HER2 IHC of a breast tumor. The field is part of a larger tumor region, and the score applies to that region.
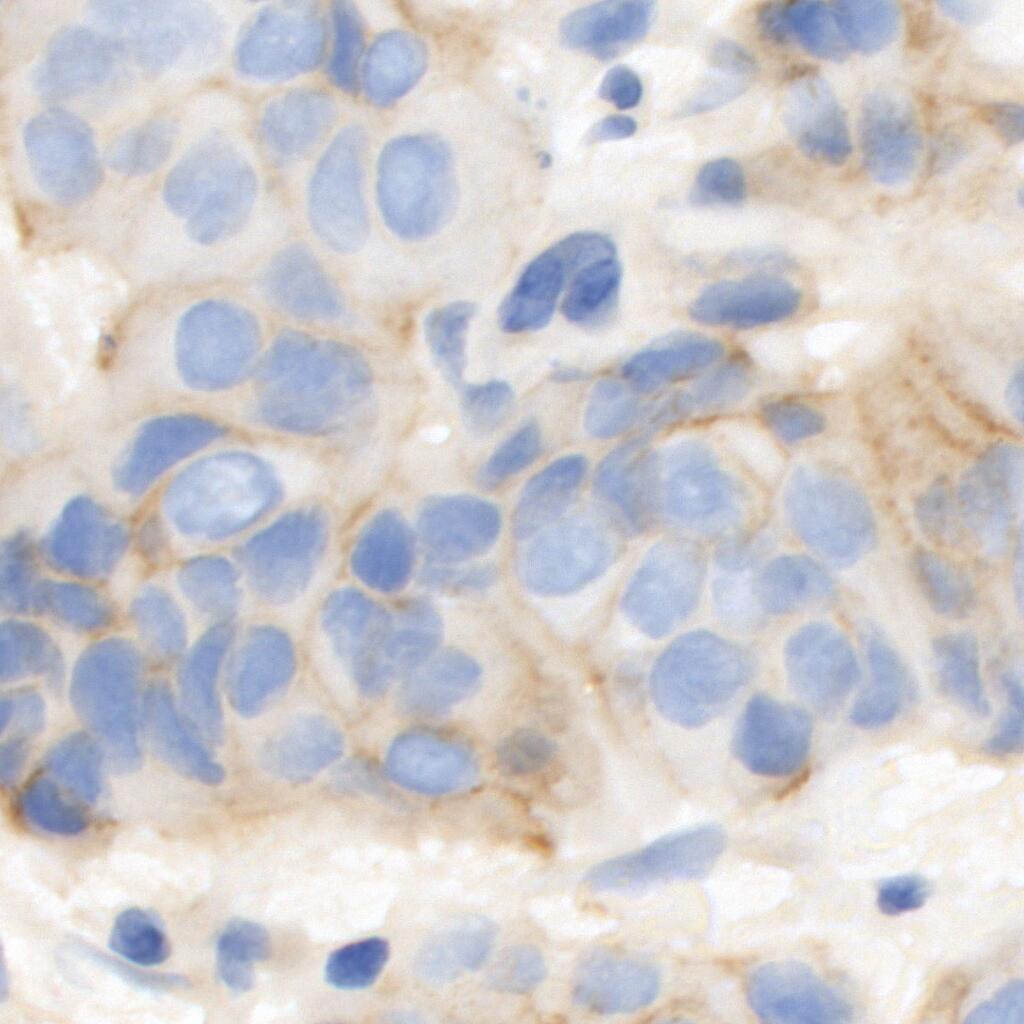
Region's HER2 IHC score: 1+
Interpretation: negative